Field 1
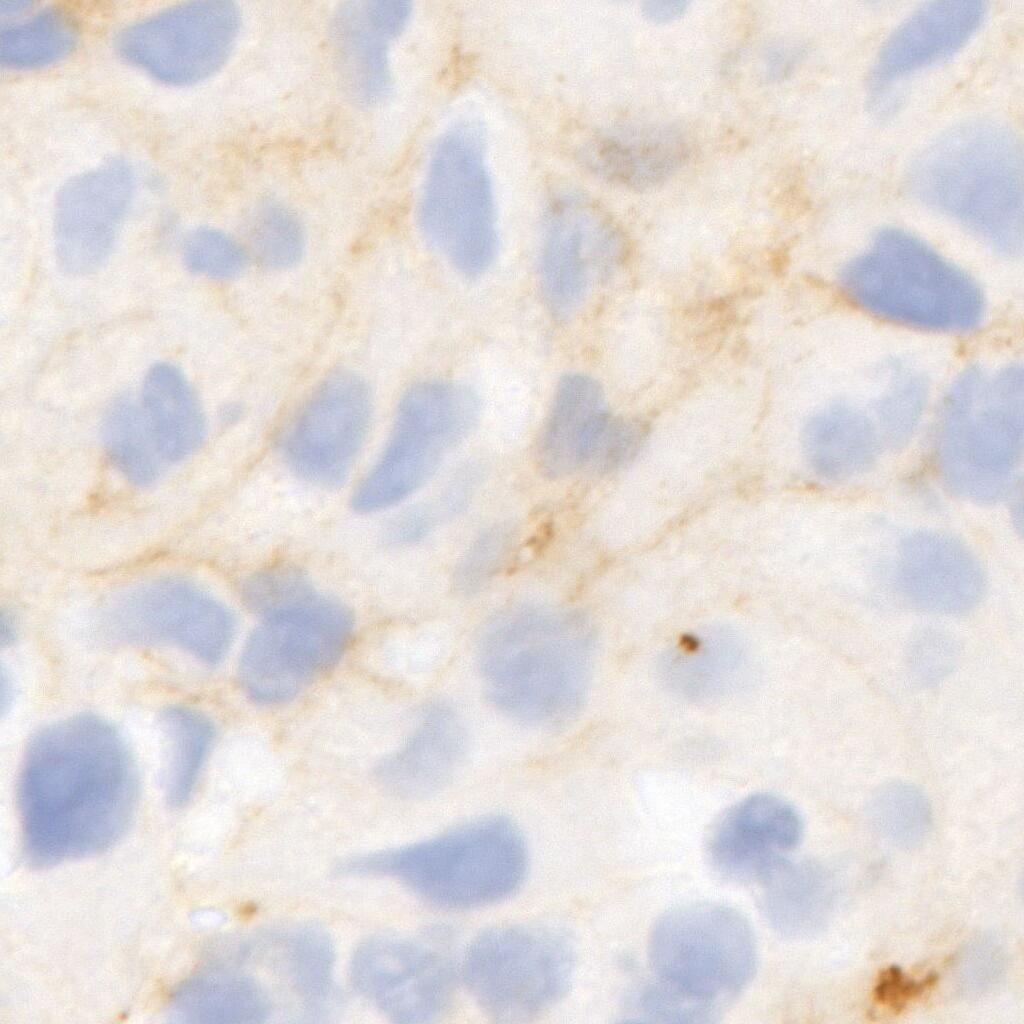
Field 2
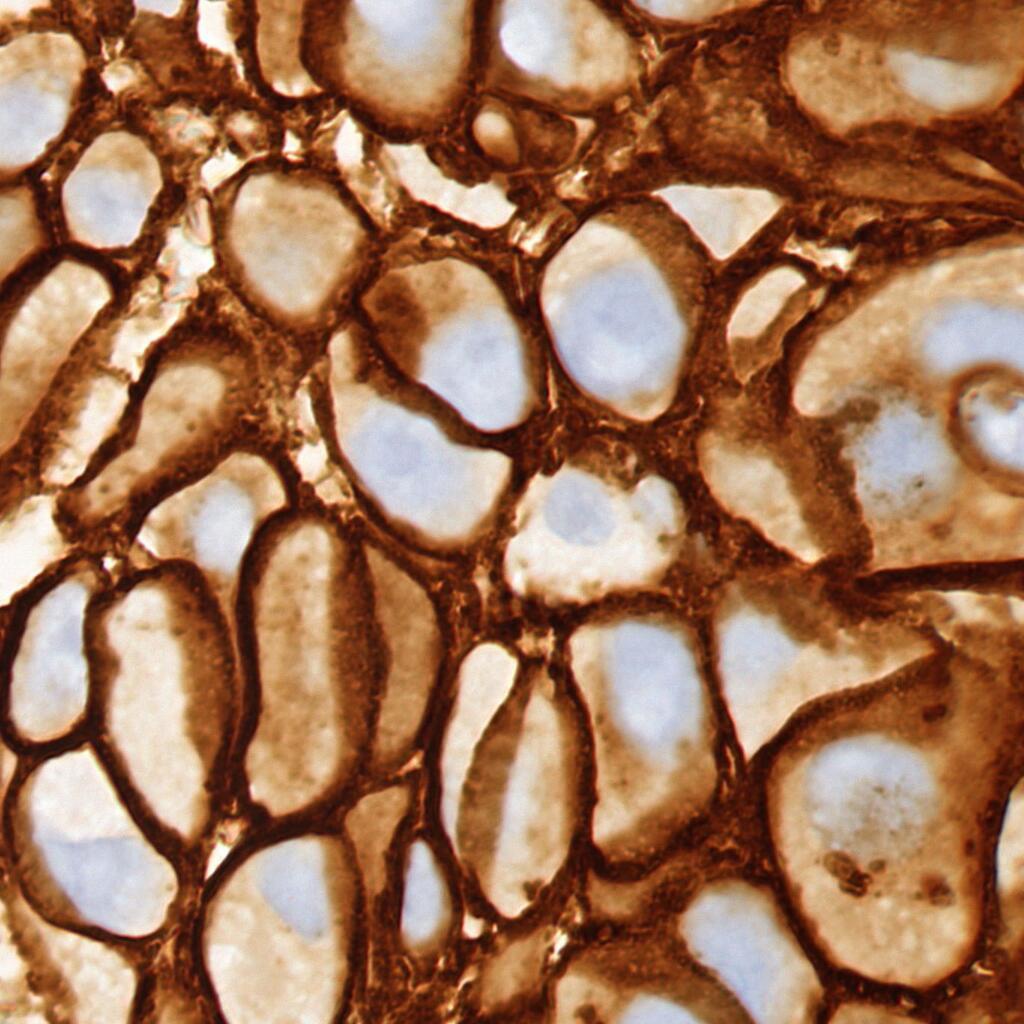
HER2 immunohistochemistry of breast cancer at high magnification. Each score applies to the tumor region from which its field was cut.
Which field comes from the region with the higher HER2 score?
The region of Field 2 (3+) scores higher than the region of Field 1 (1+).
Field 1: negative.
Field 2: positive.